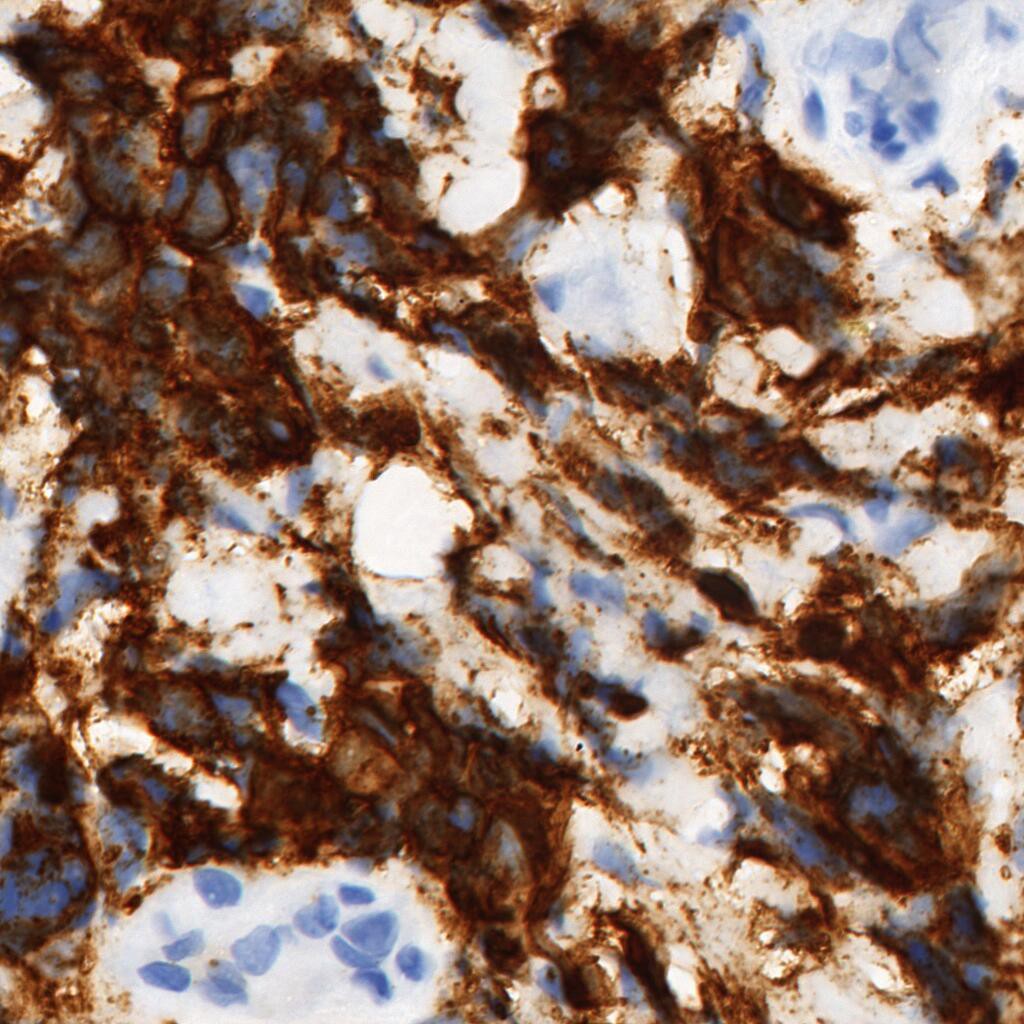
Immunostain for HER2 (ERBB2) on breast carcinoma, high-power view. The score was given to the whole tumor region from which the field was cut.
The region scores 3+, a score defined as strong, complete circumferential membrane staining in more than 10% of tumor cells. The result is positive.